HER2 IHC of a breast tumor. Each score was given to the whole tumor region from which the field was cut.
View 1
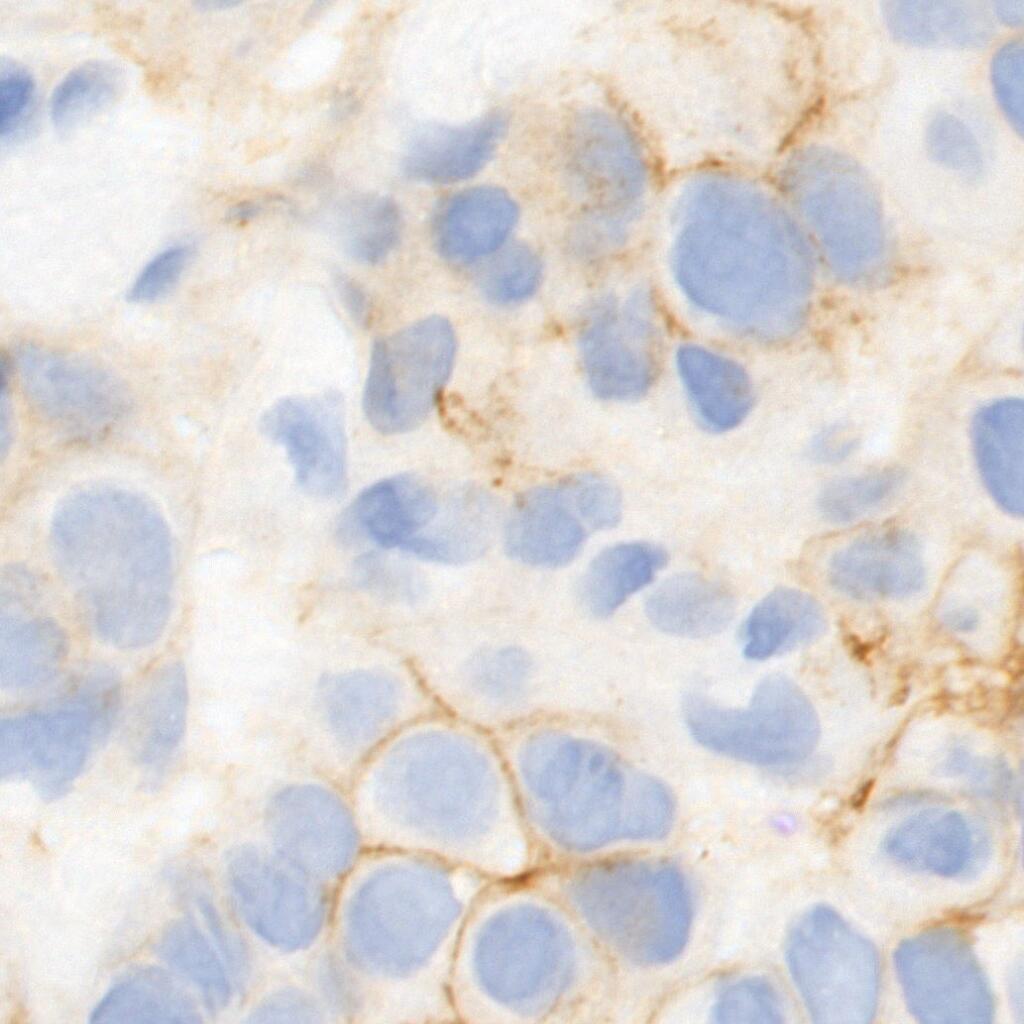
{"region_her2_ihc_score": "1+", "interpretation": "negative"}
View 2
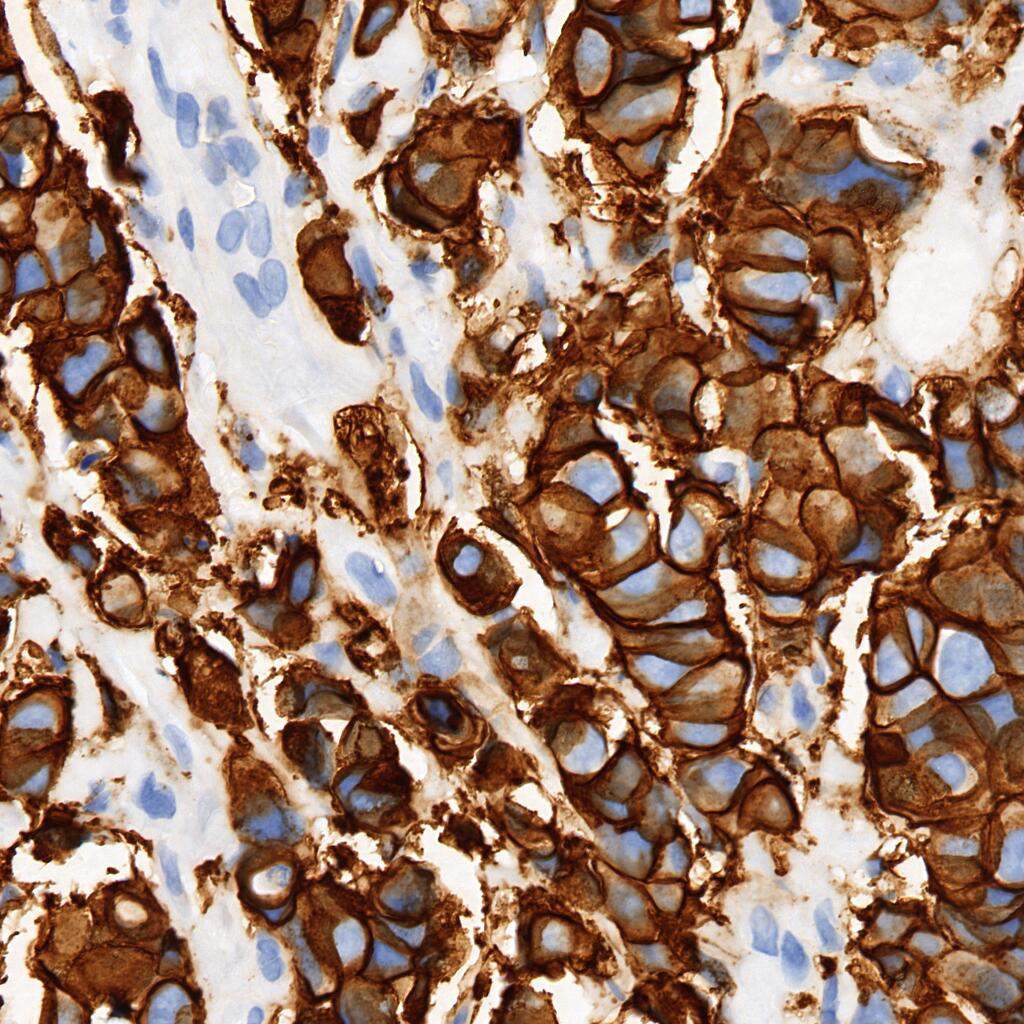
{"region_her2_ihc_score": "3+", "interpretation": "positive"}